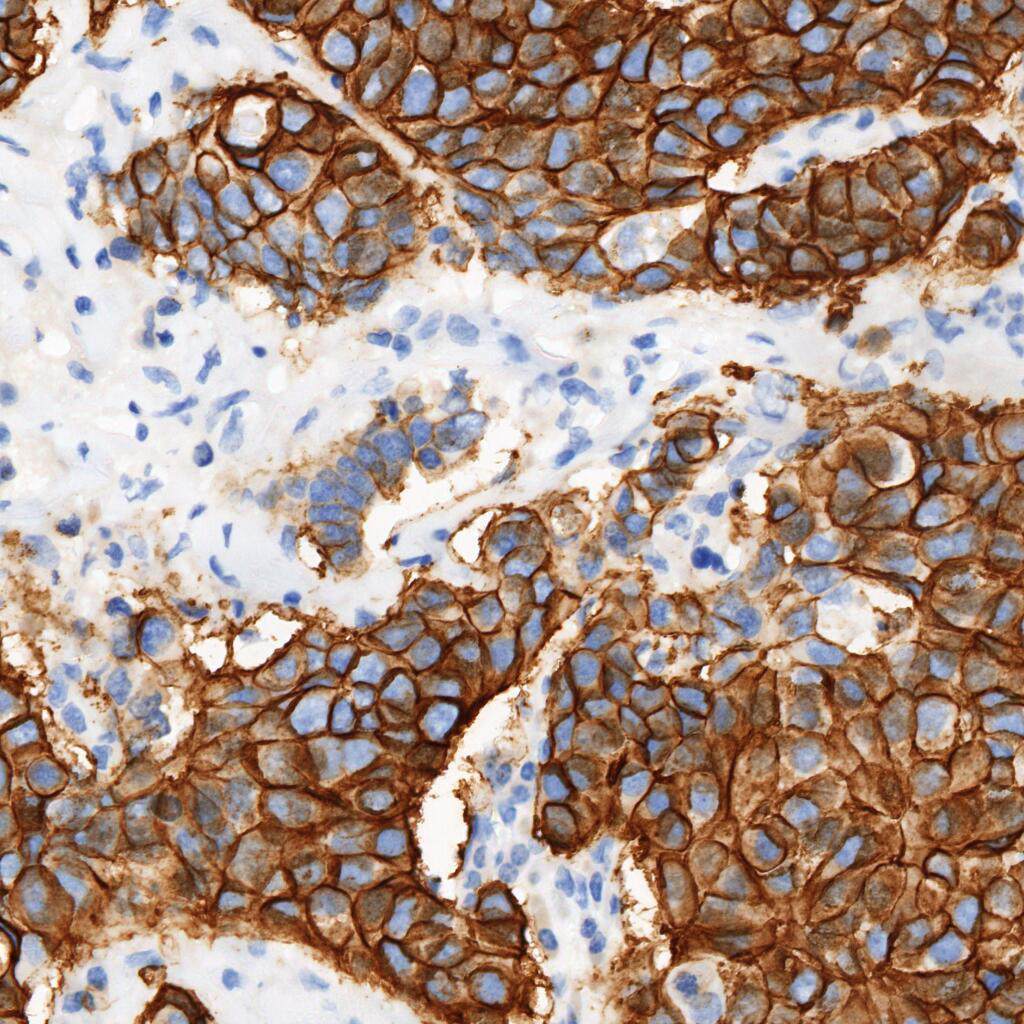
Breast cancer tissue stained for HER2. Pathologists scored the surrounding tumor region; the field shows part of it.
The region scores 3+, which is positive.